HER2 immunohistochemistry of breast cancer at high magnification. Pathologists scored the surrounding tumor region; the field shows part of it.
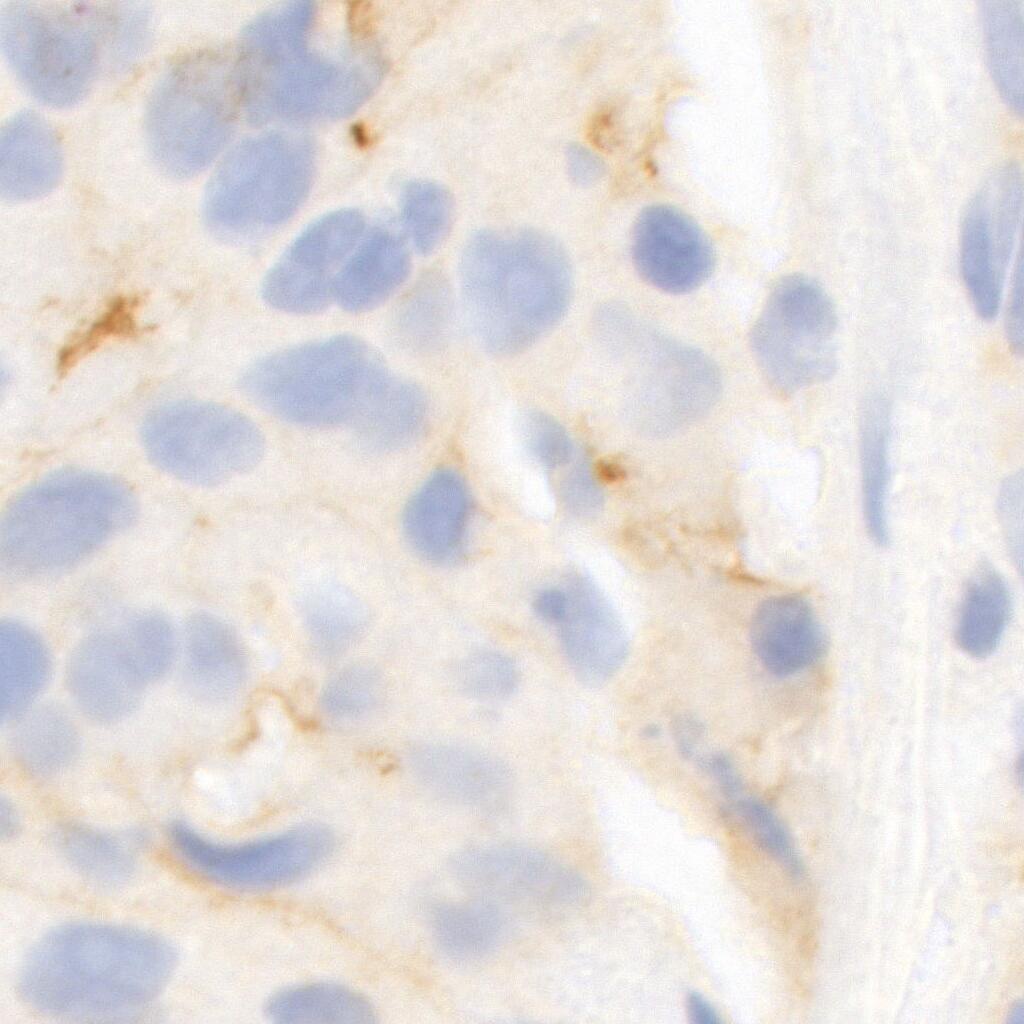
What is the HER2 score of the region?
The region scores 1+, a score defined as faint or weak, incomplete membrane staining. The result is negative.